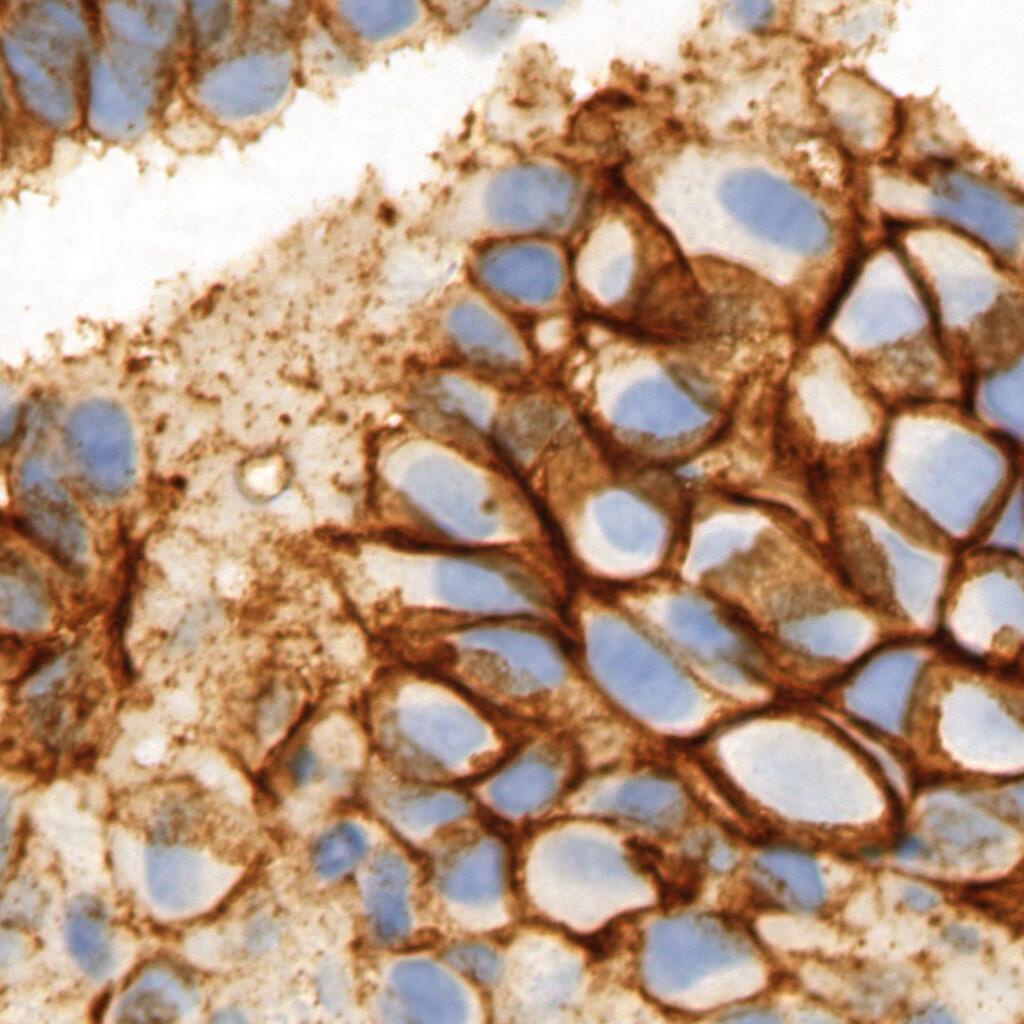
Breast cancer tissue stained for HER2.
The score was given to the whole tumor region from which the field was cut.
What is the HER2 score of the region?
Region's HER2 IHC score: 3+ (positive).